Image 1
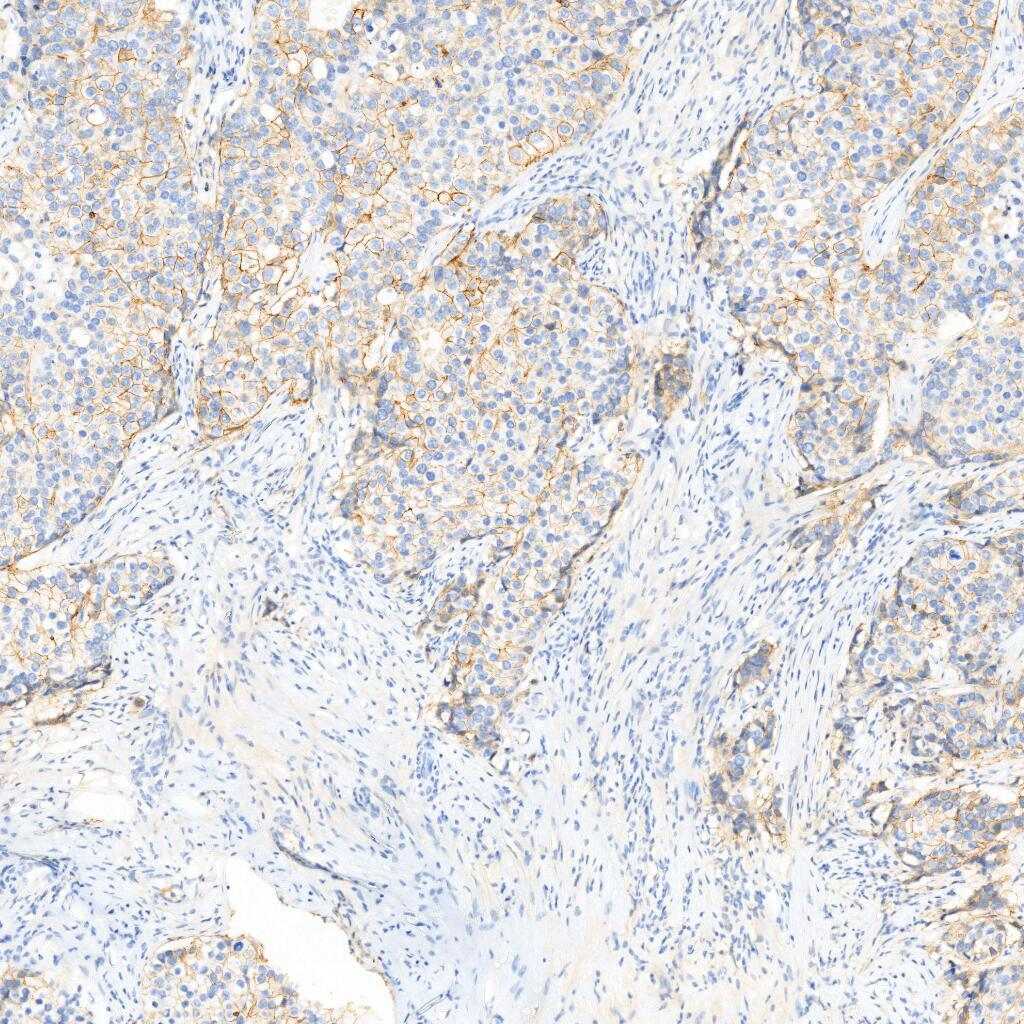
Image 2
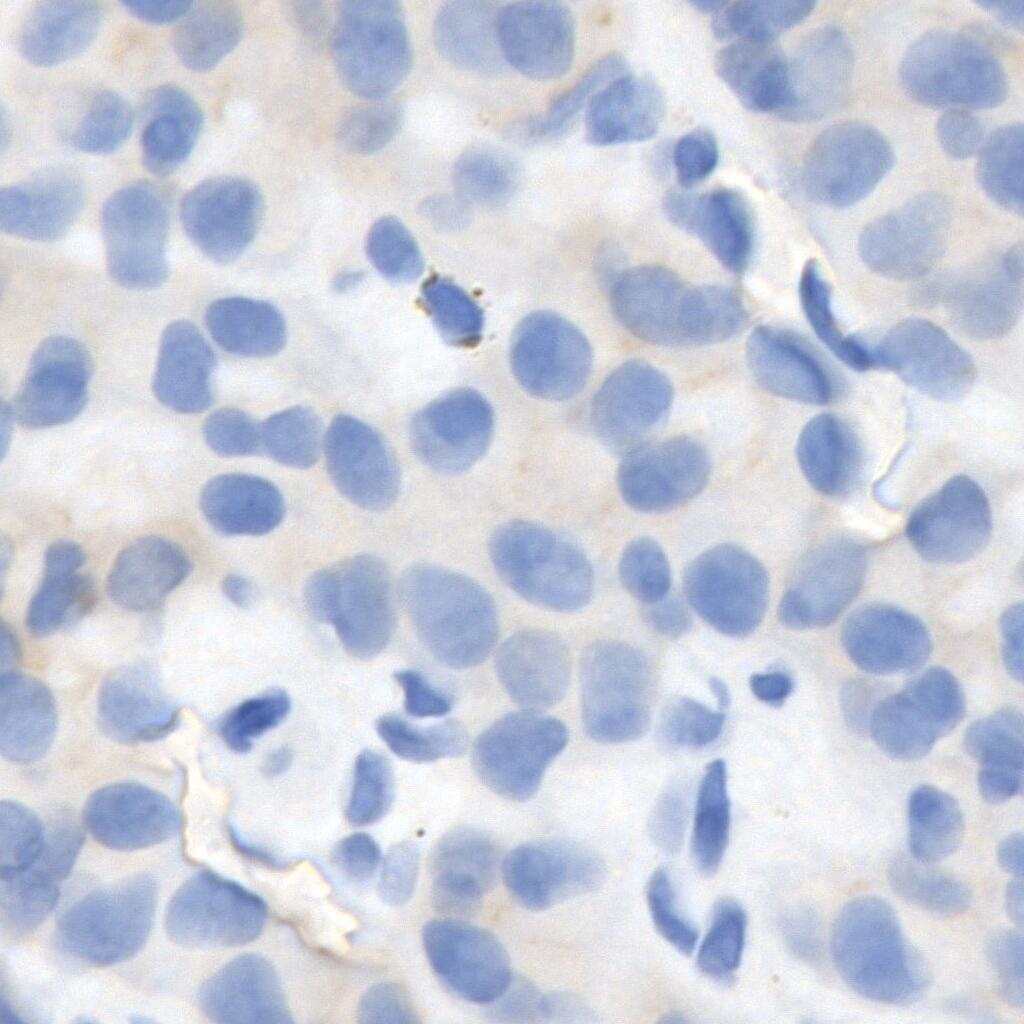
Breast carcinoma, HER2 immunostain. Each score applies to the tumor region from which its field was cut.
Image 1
The region scores 2+, a score defined as weak to moderate complete membrane staining in more than 10% of tumor cells. The result is equivocal.
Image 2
The region is negative for HER2 by immunohistochemistry (score 0).